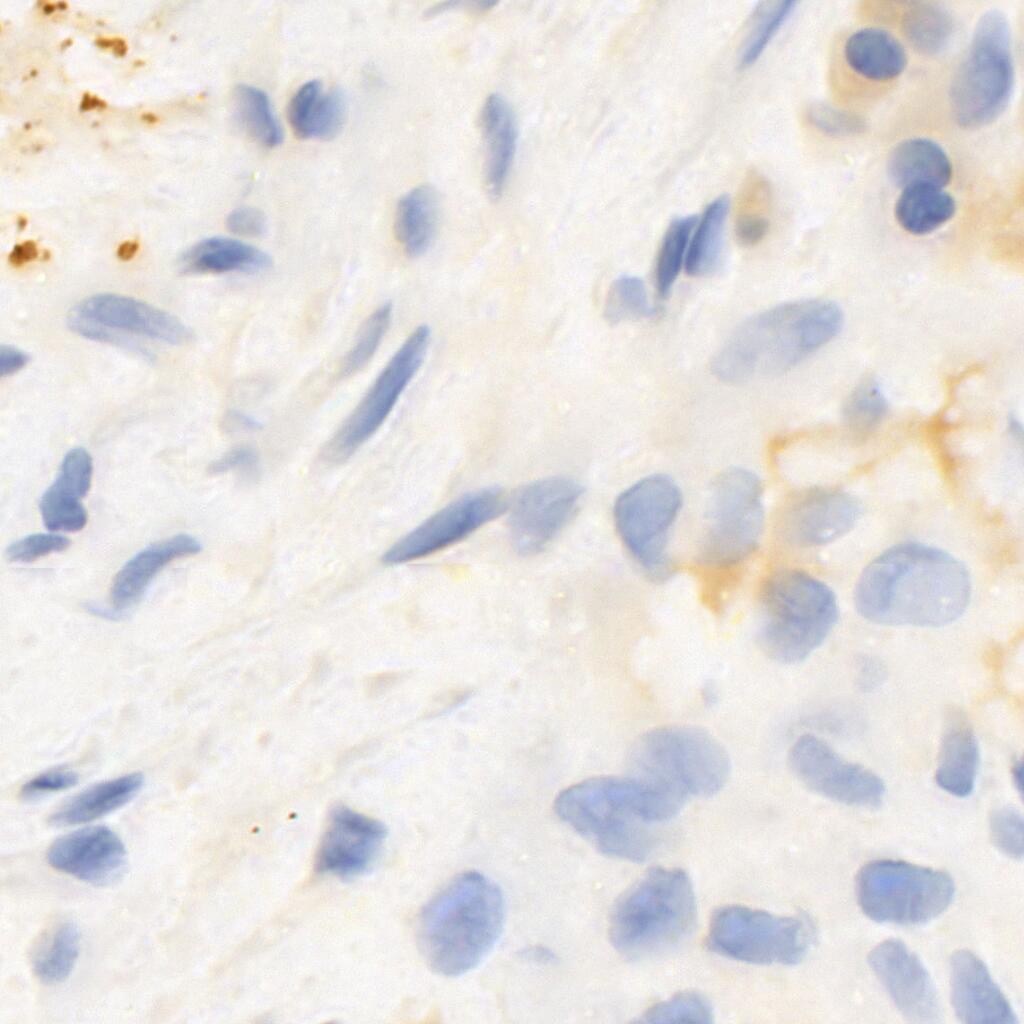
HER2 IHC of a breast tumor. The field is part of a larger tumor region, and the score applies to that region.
The region is negative for HER2 by immunohistochemistry (score 1+).